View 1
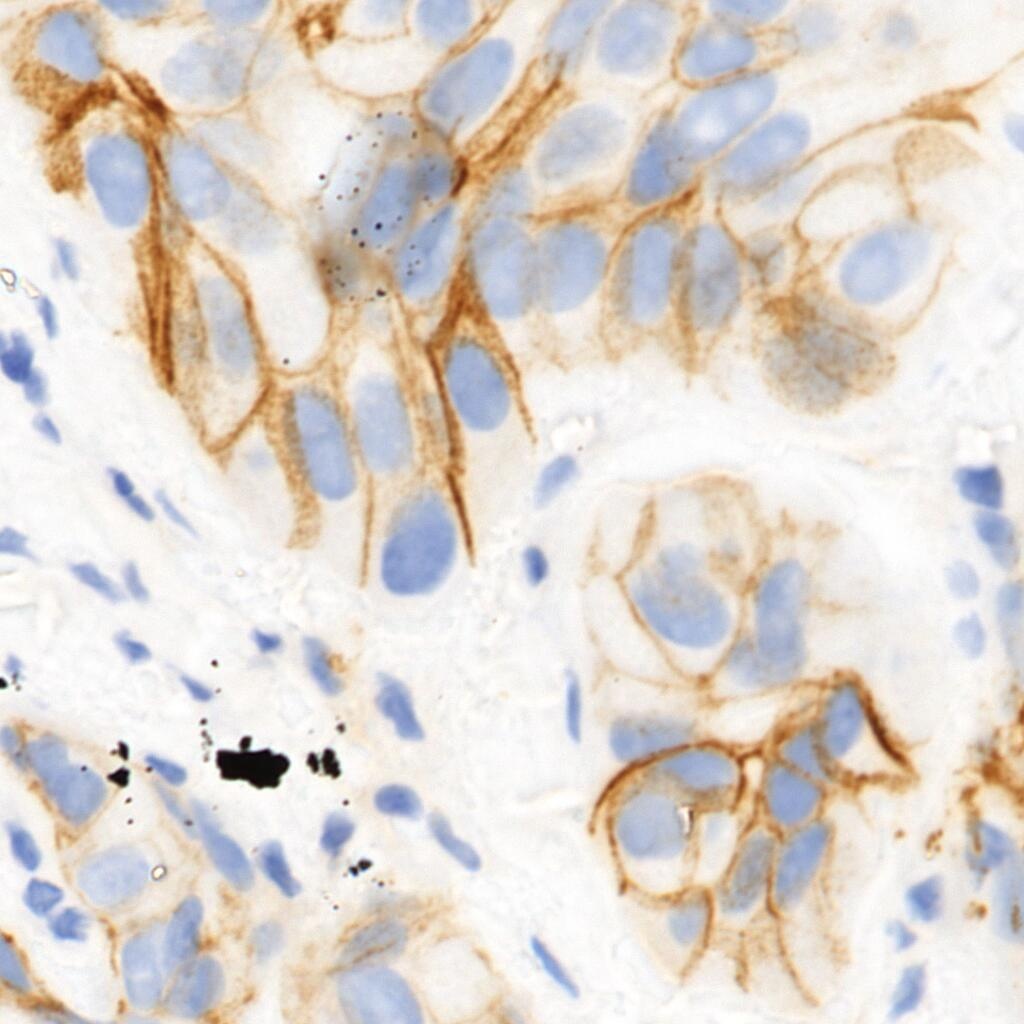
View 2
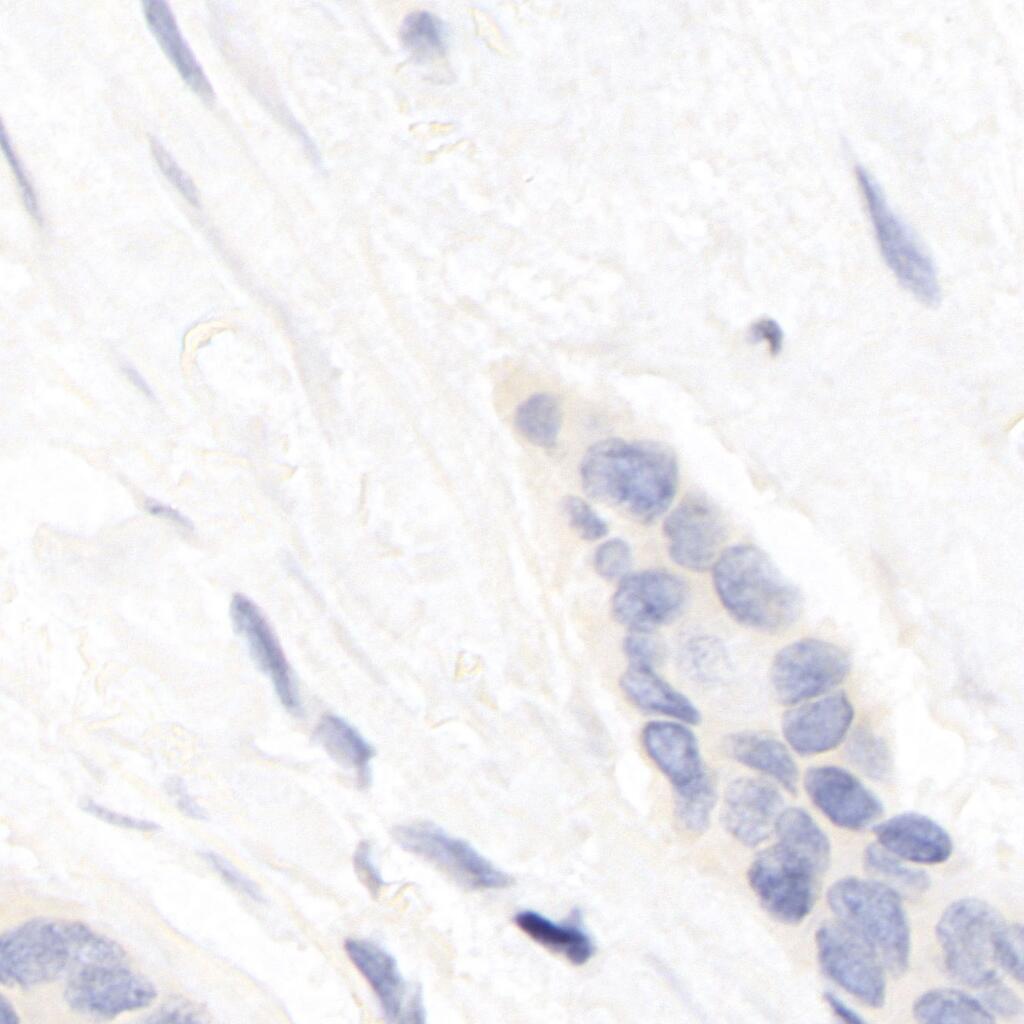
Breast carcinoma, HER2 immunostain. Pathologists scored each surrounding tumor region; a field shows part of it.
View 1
HER2 score of the region: 2+, equivocal. This score means weak to moderate complete membrane staining in more than 10% of tumor cells.
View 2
HER2 score of the region: 0, negative.